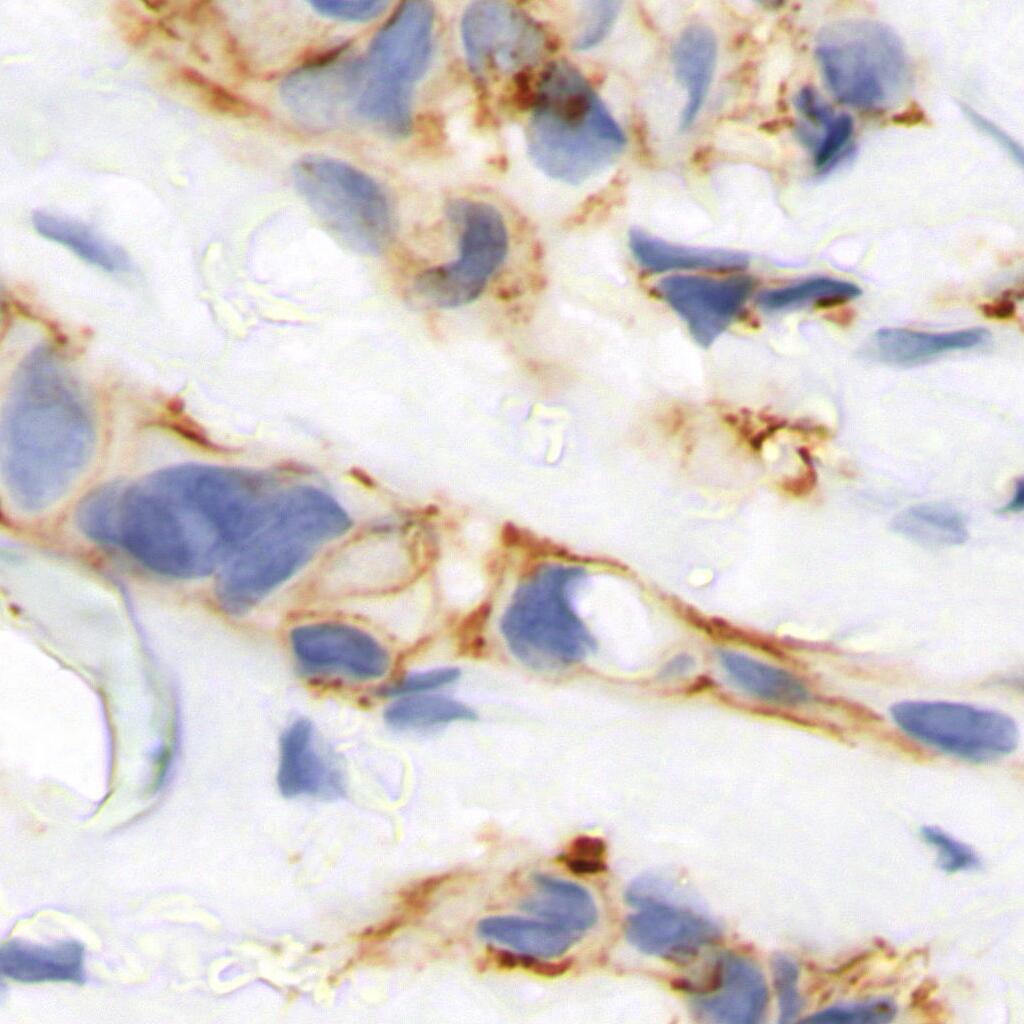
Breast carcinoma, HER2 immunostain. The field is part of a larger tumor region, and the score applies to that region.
HER2 score of the region: 1+, negative.